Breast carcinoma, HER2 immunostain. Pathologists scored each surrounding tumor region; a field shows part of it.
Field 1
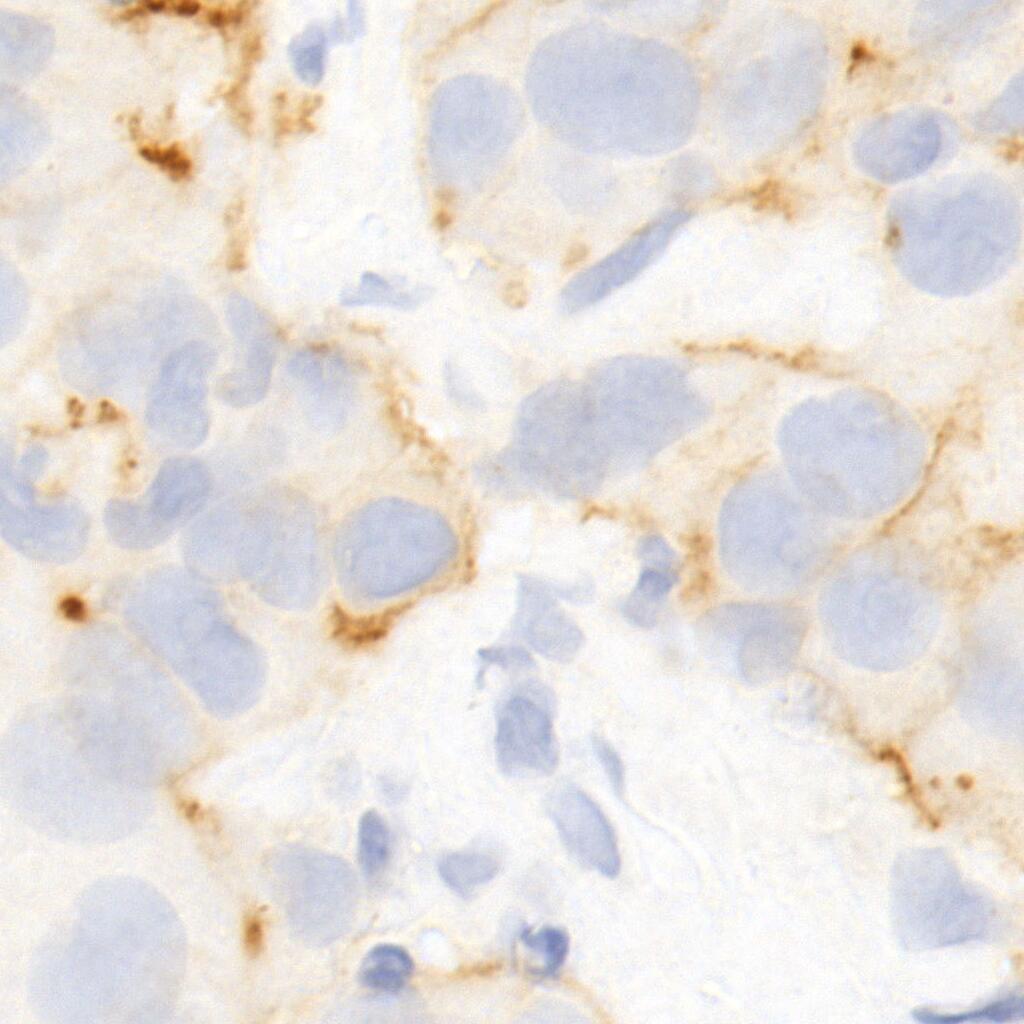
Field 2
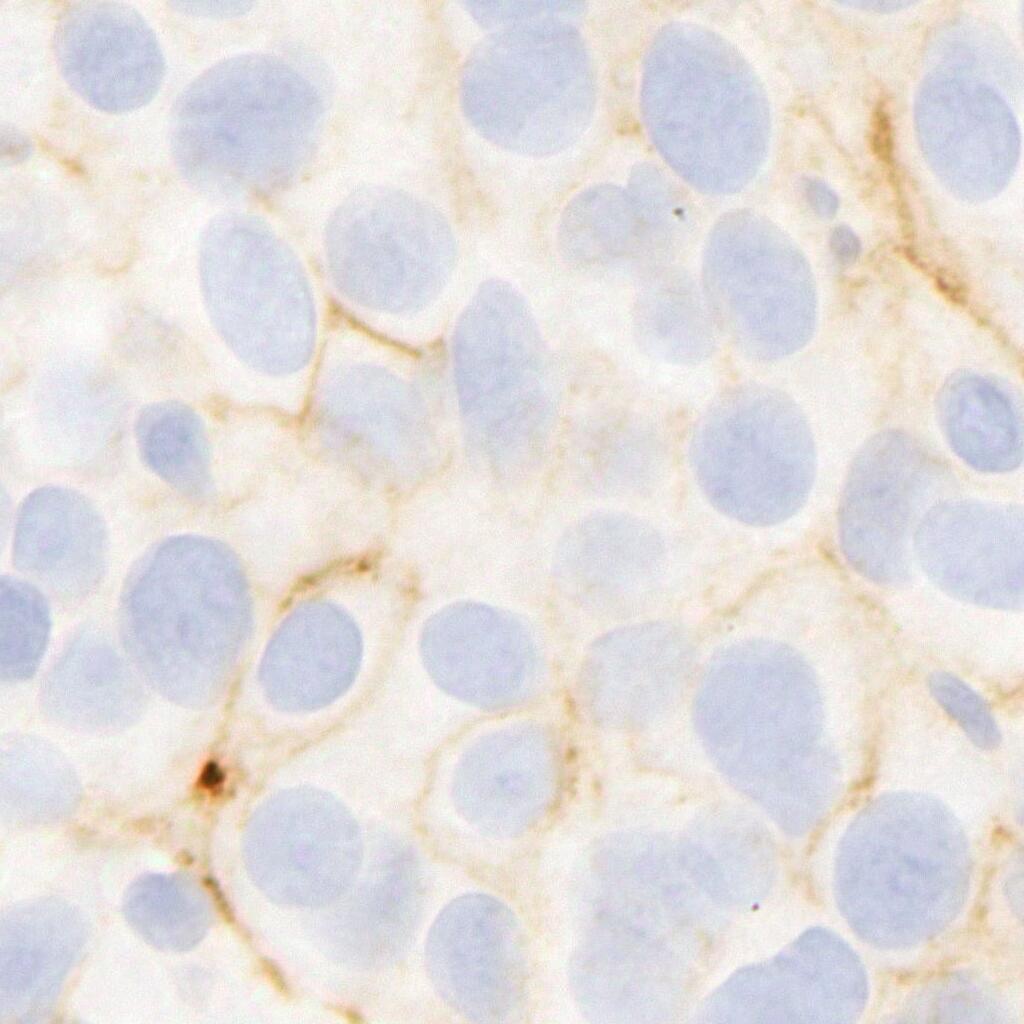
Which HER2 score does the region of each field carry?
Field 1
The region scores 1+, which is negative. One field does not decide a patient's score, which is read over all tumor cells in the specimen.
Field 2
IHC score of the tumor region: 1+ (negative).